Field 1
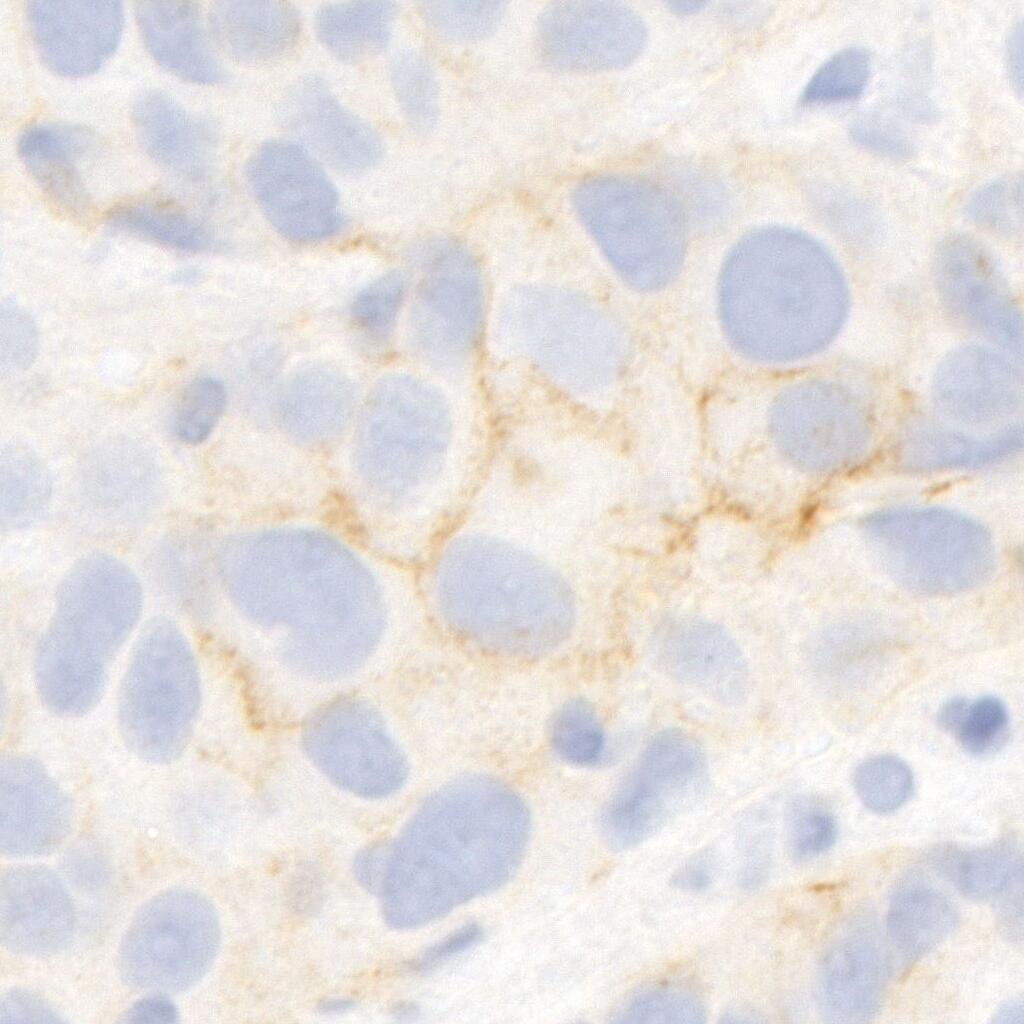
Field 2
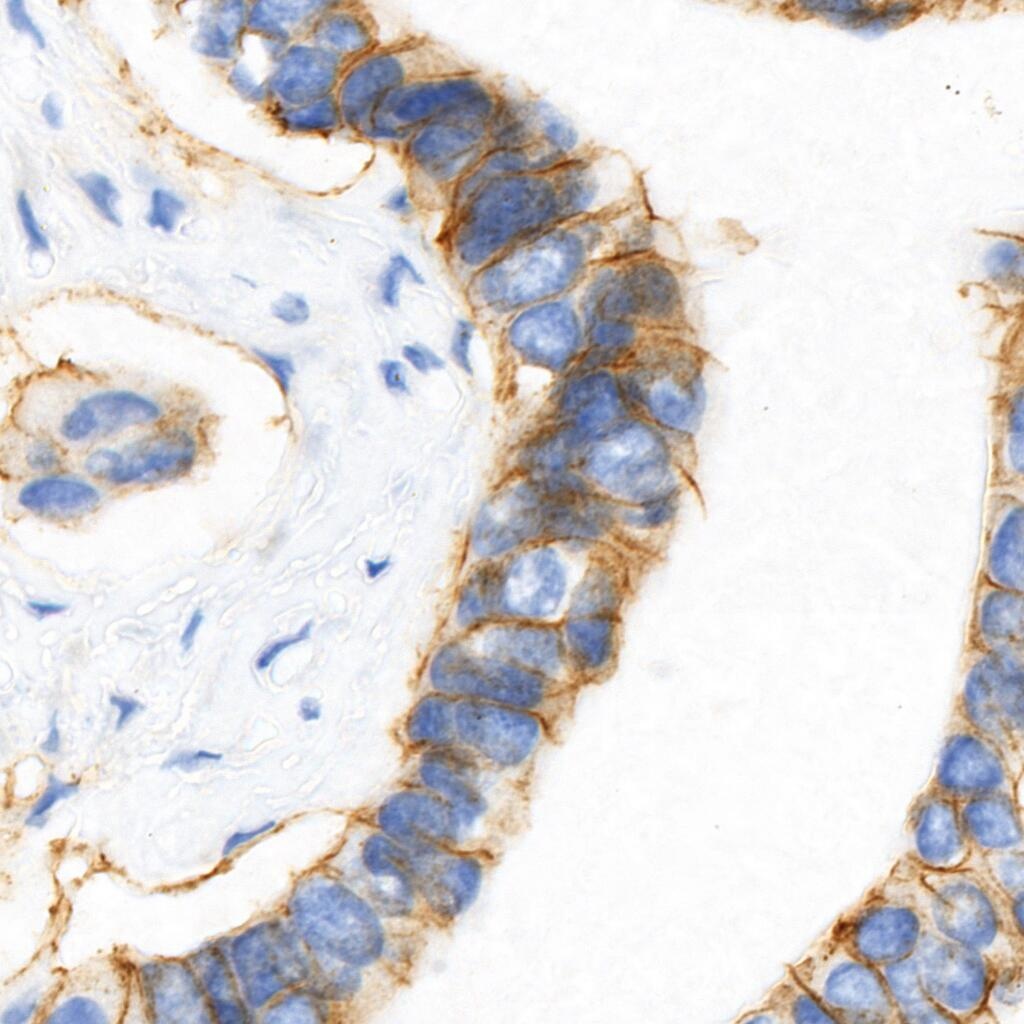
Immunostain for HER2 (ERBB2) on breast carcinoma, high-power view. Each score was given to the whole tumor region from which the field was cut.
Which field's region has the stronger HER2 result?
The region of Field 2 (2+) scores higher than the region of Field 1 (1+).
Field 1: negative.
Field 2: equivocal.